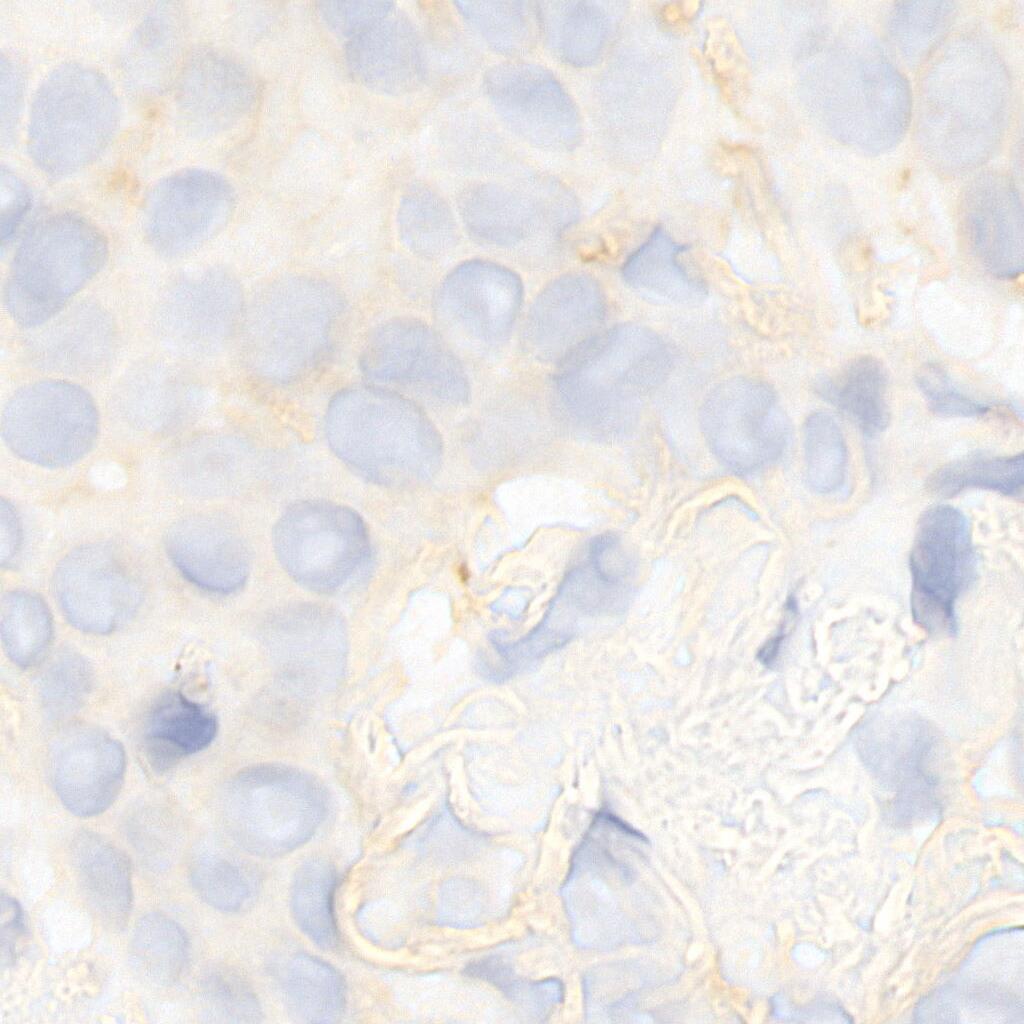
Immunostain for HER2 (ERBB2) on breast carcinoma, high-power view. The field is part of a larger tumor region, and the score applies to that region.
IHC score of the tumor region: 0
Interpretation: negative